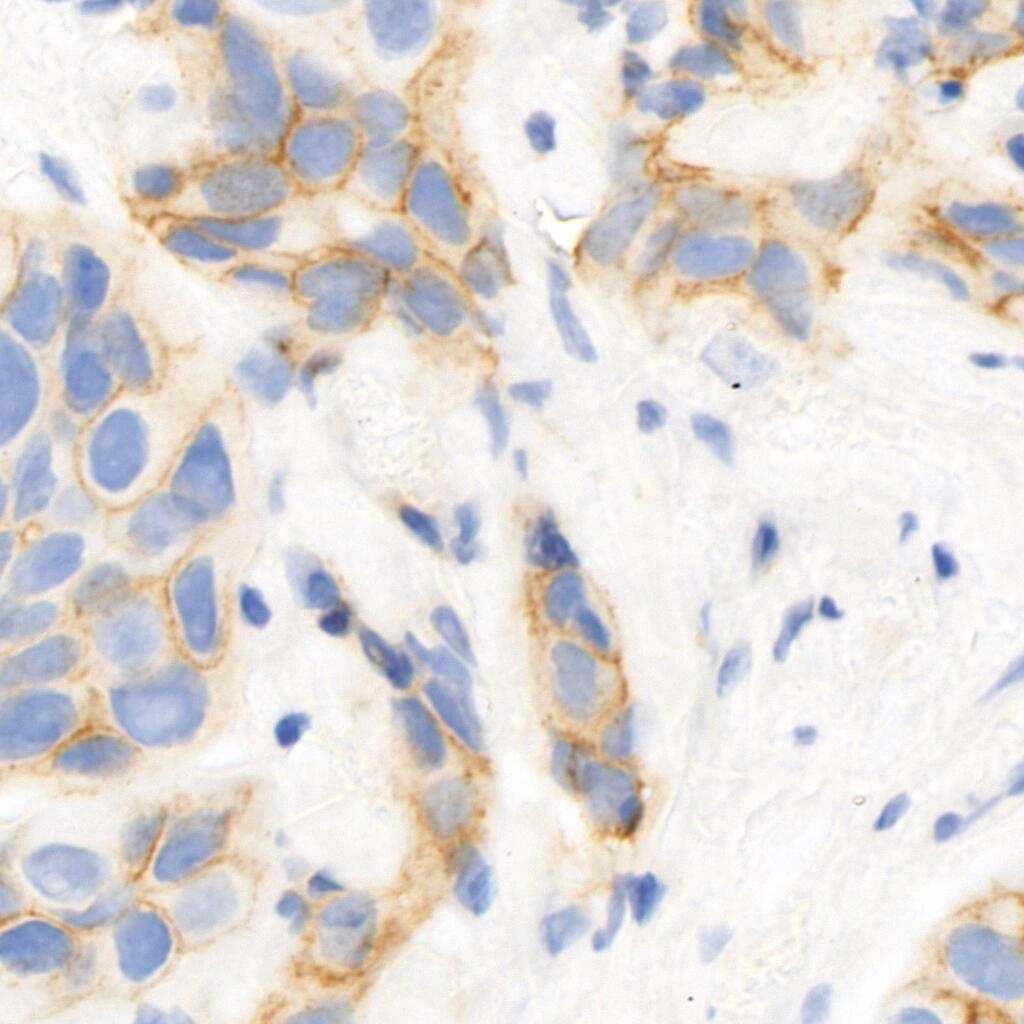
HER2 IHC of a breast tumor.
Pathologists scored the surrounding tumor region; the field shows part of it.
Region's HER2 IHC score: 2+ (equivocal).